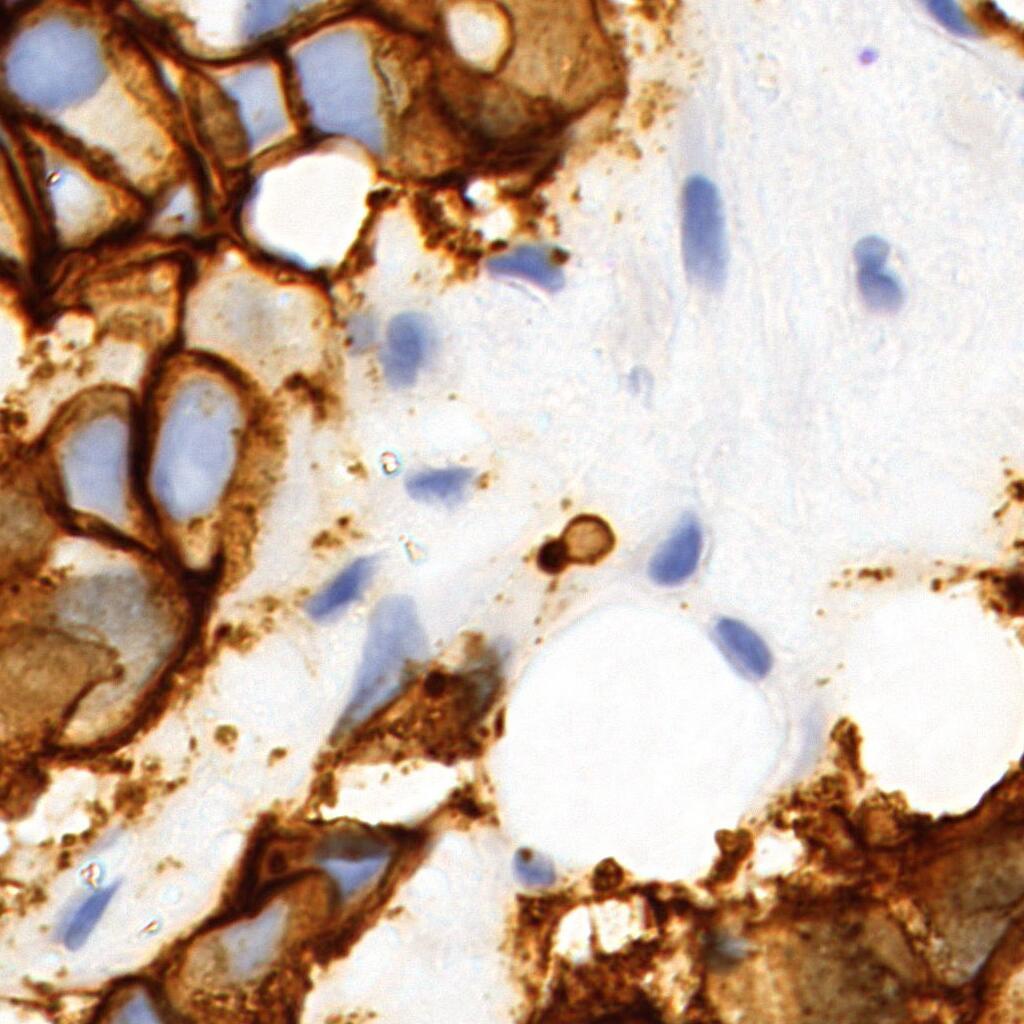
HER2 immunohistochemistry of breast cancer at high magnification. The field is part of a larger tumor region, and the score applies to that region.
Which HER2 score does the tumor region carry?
The region is positive for HER2 by immunohistochemistry (score 3+).